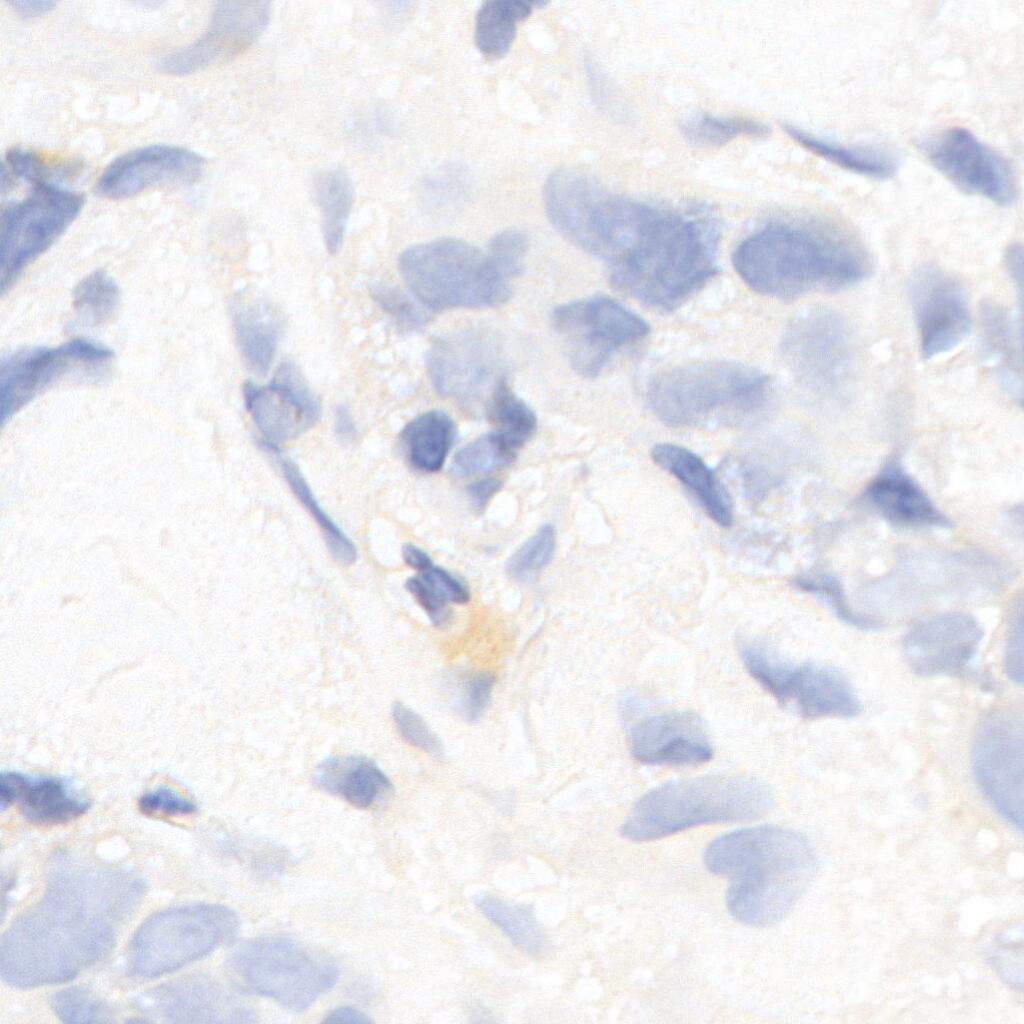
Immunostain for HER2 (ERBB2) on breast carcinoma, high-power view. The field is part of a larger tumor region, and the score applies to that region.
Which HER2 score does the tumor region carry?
IHC score of the tumor region: 0 (negative). A patient's HER2 score is read over the whole tumor, not one field.